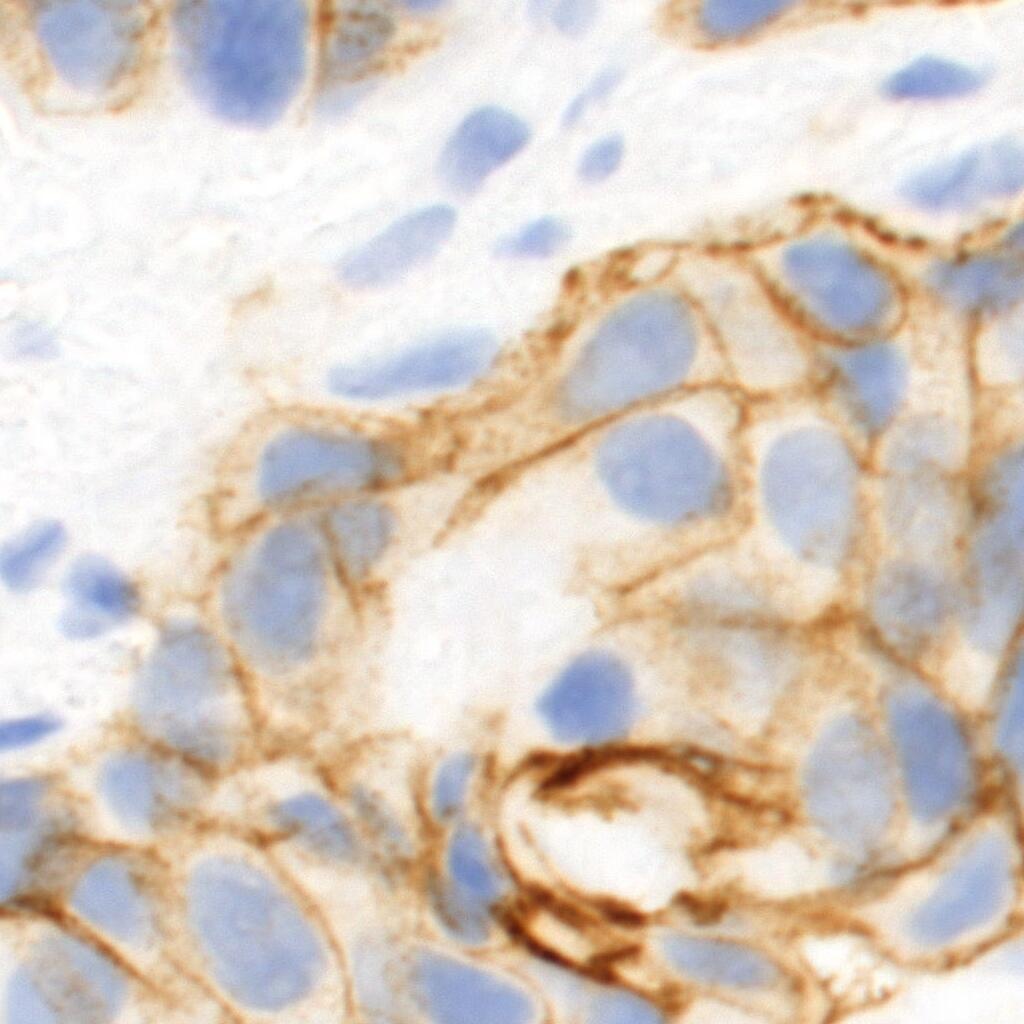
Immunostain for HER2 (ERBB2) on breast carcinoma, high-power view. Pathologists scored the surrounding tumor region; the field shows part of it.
The region scores 2+, a score defined as weak to moderate complete membrane staining in more than 10% of tumor cells. The result is equivocal. One field does not decide a patient's score, which is read over all tumor cells in the specimen.